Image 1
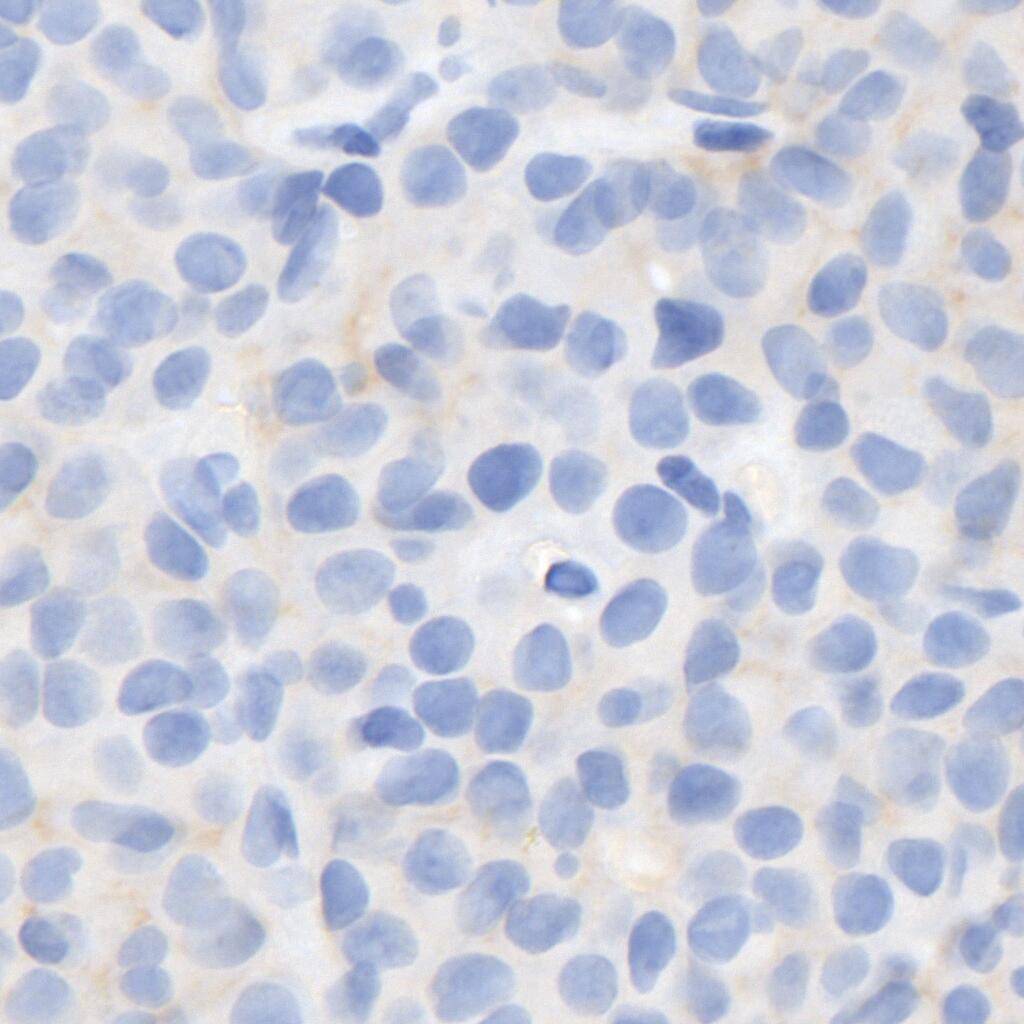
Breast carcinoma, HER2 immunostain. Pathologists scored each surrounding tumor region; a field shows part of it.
The region is negative for HER2 by immunohistochemistry (score 0).
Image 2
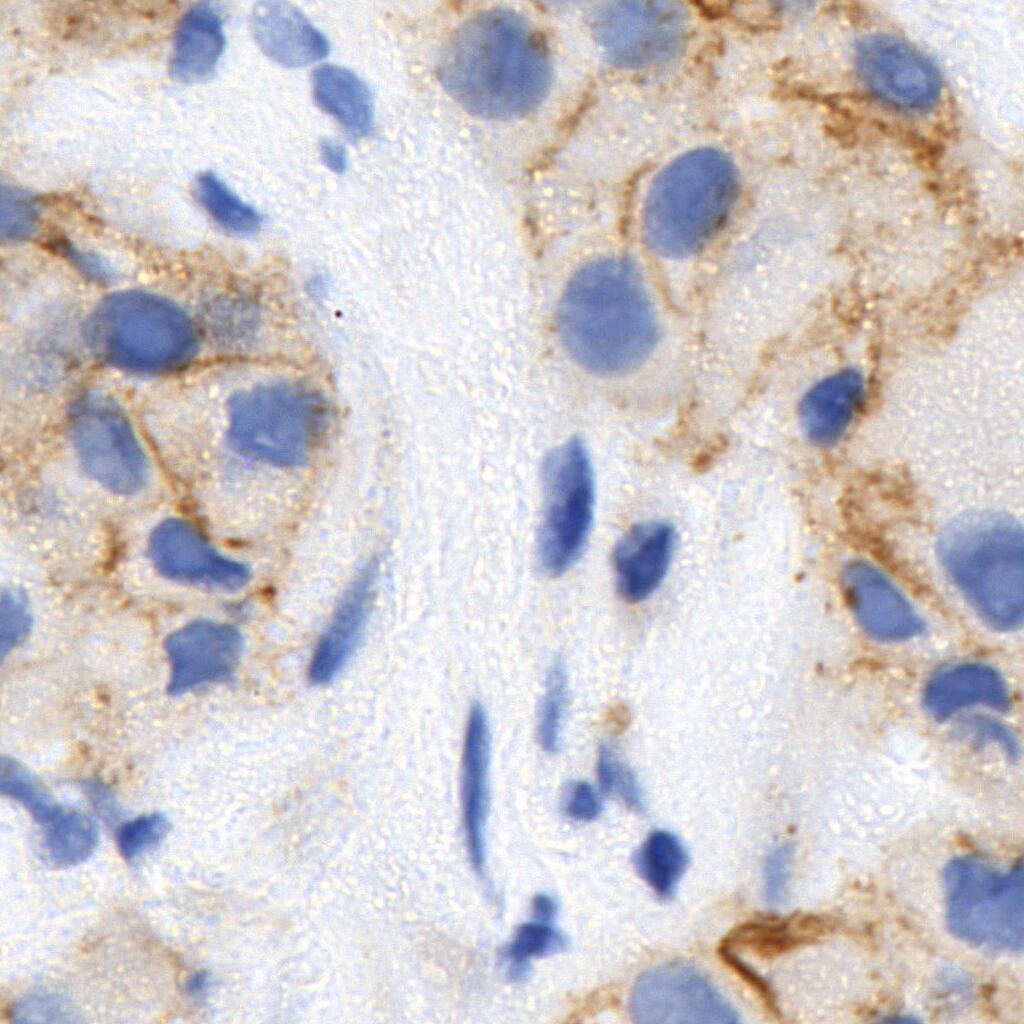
The region scores 2+, which is equivocal.